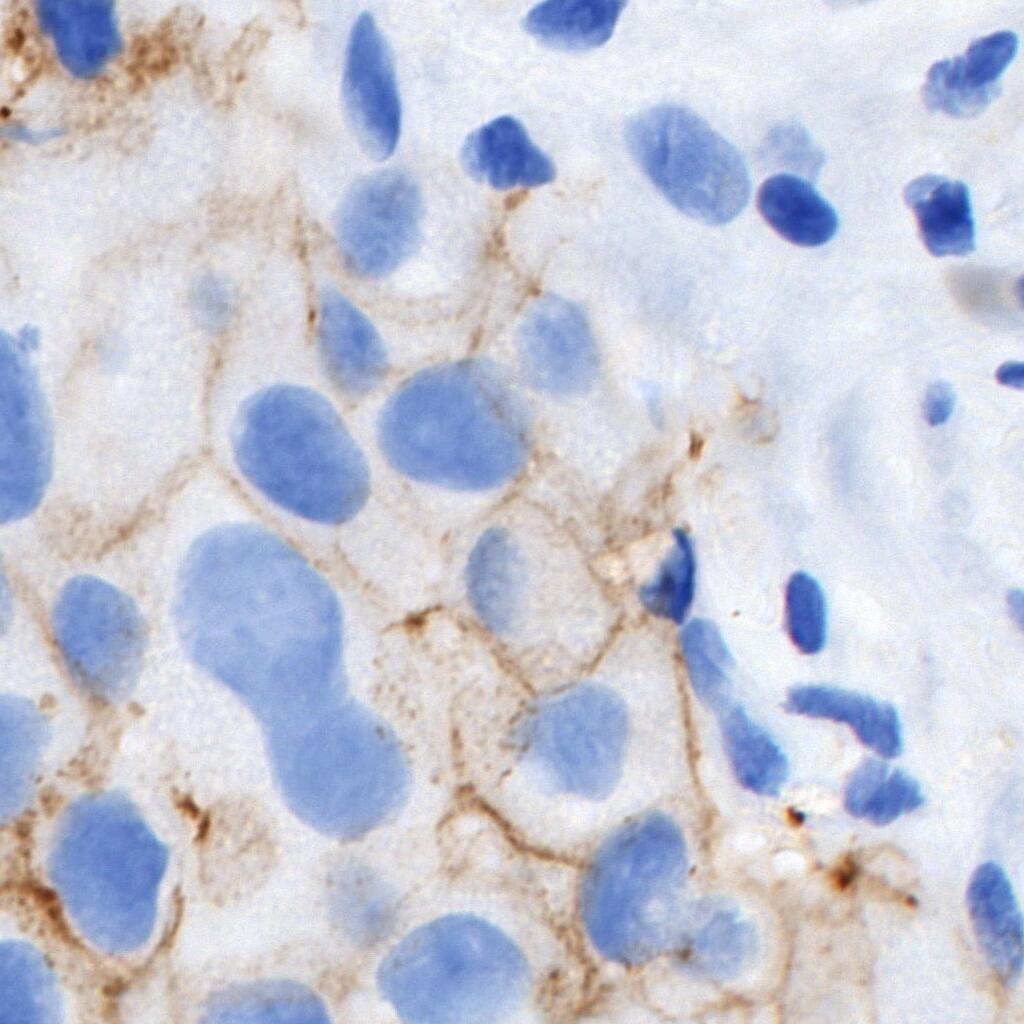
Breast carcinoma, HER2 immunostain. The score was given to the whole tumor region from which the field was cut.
Region's HER2 IHC score: 2+, equivocal. This score means weak to moderate circumferential membrane staining in over 10% of tumor cells.